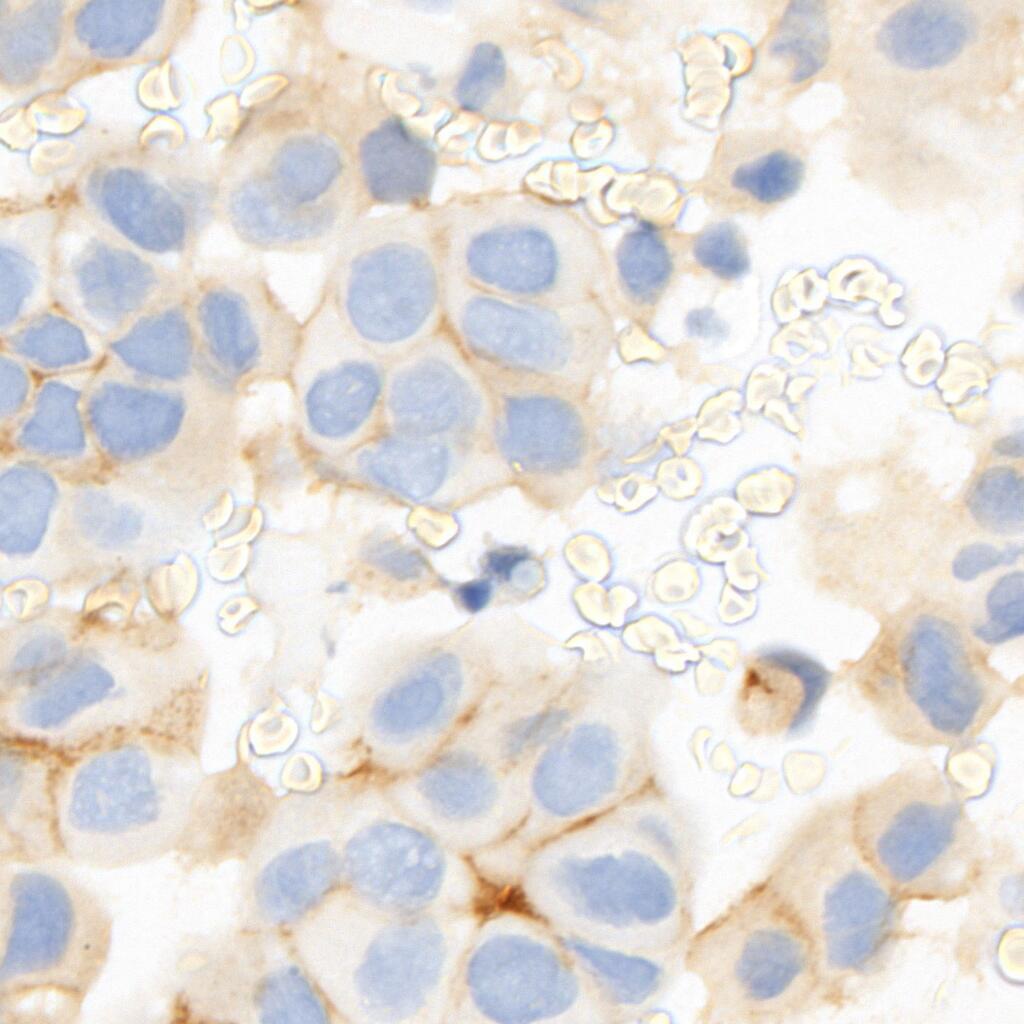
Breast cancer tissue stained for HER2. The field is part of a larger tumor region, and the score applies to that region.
IHC score of the tumor region: 1+
Interpretation: negative